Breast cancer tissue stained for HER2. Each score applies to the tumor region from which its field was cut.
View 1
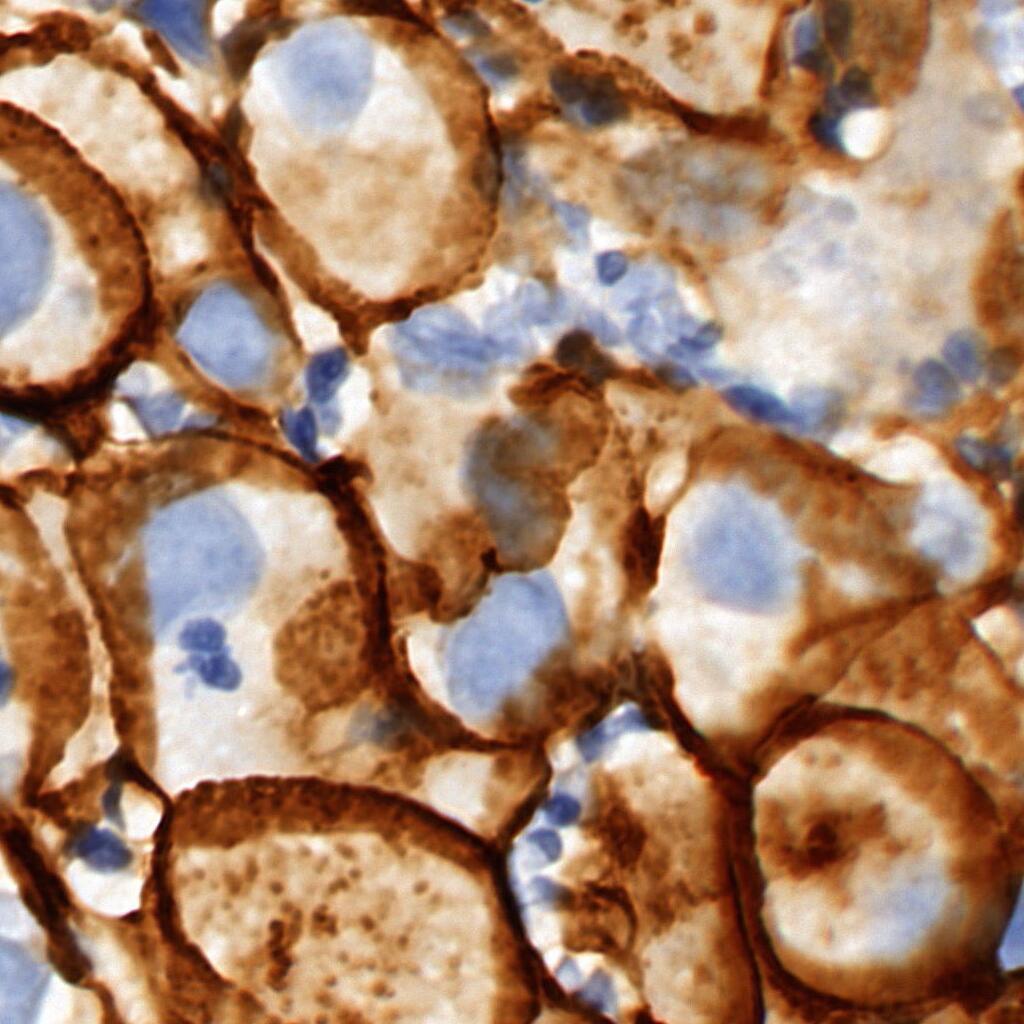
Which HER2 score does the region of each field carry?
IHC score of the tumor region: 3+ (positive). A patient's HER2 score is read over the whole tumor, not one field.
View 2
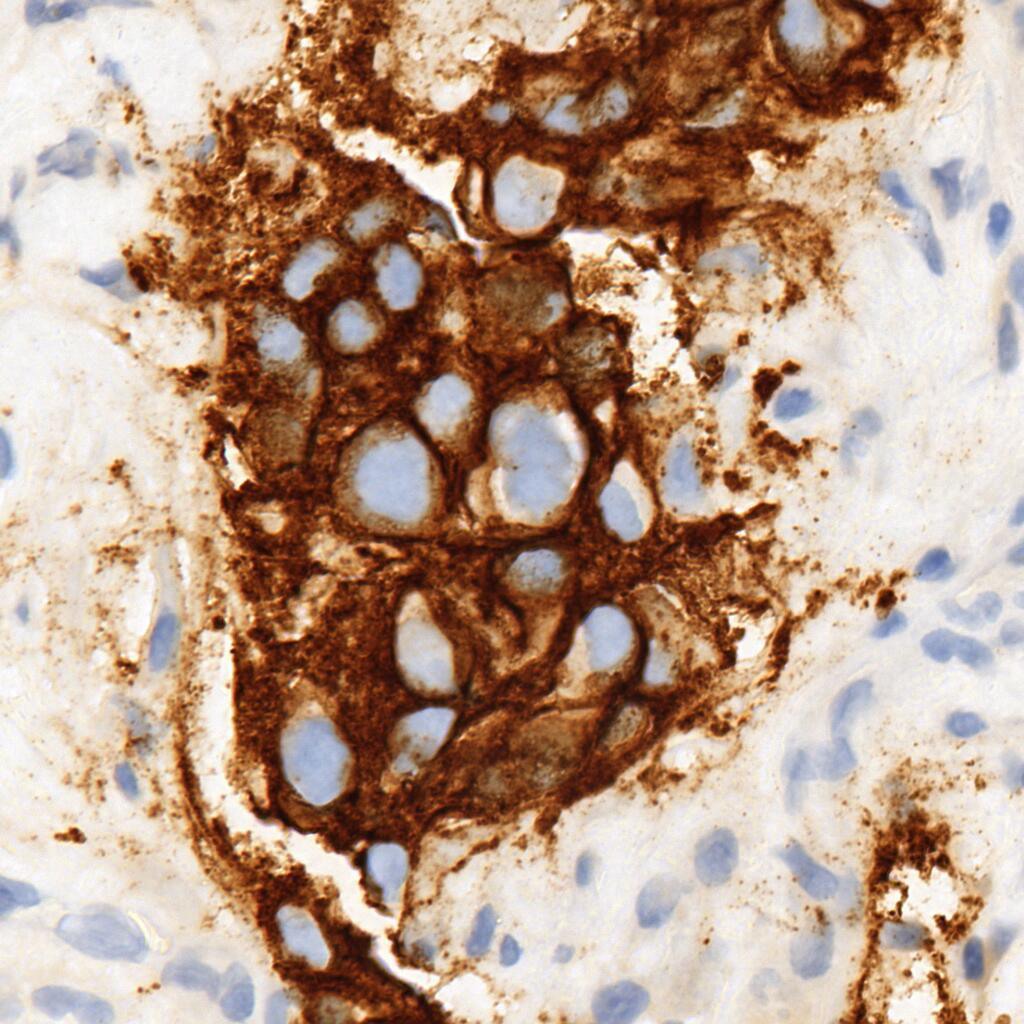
HER2 score of the region: 3+, positive.
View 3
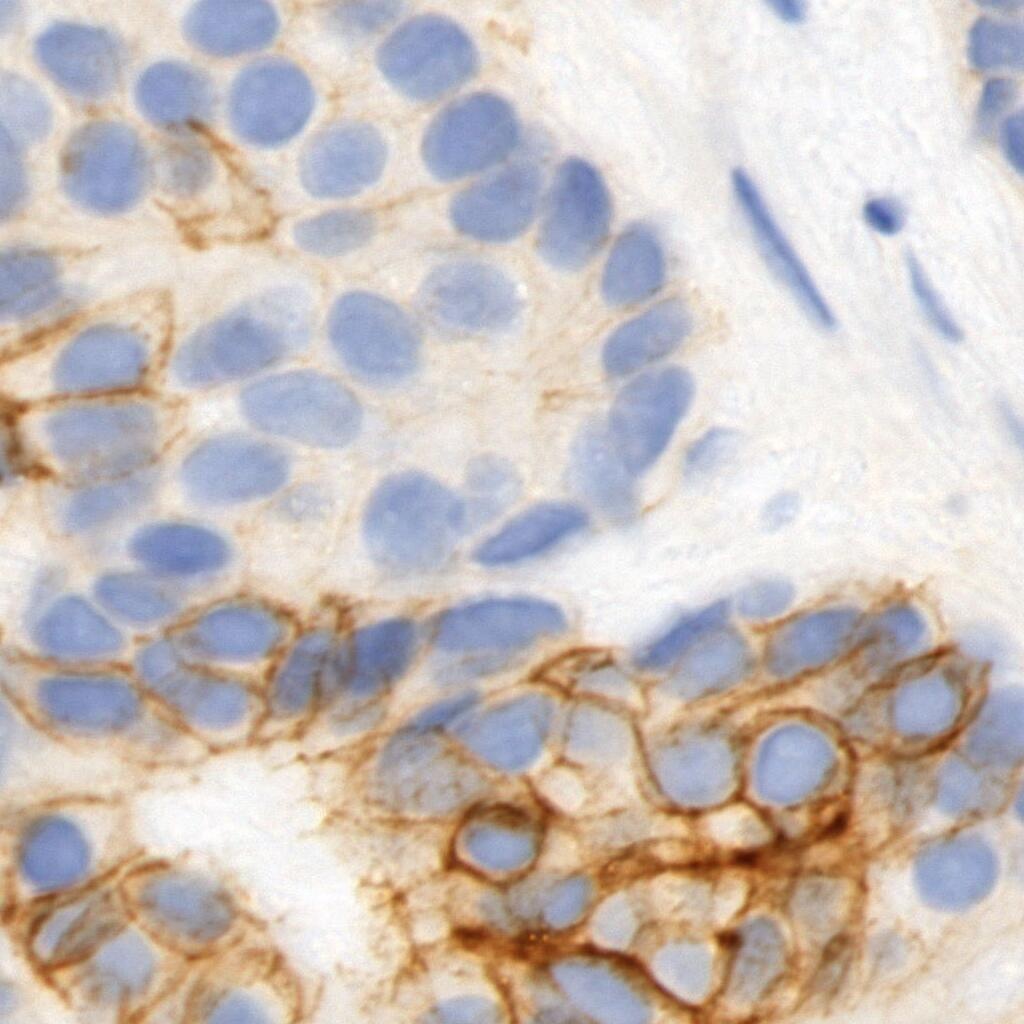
IHC score of the tumor region: 2+, equivocal. This score means weak to moderate circumferential membrane staining in over 10% of tumor cells.
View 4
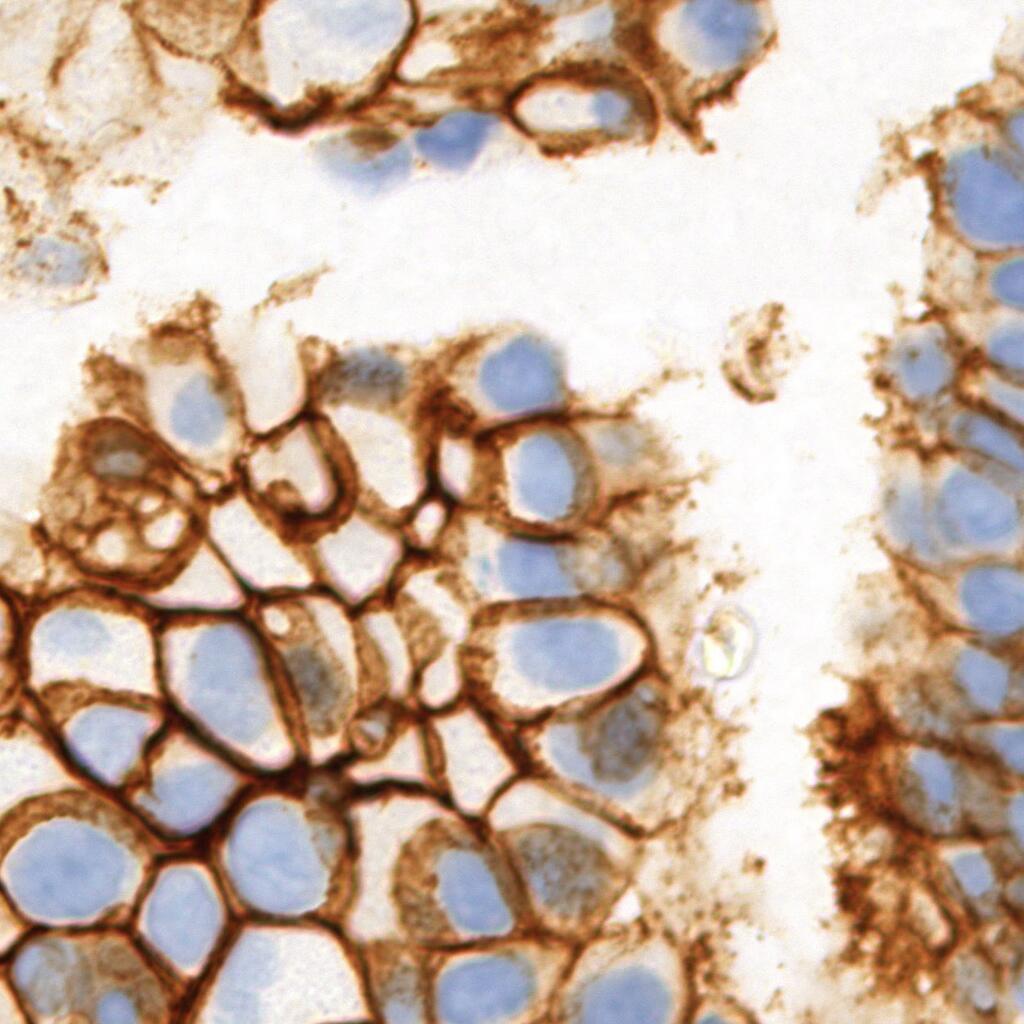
The region is positive for HER2 by immunohistochemistry (score 3+).